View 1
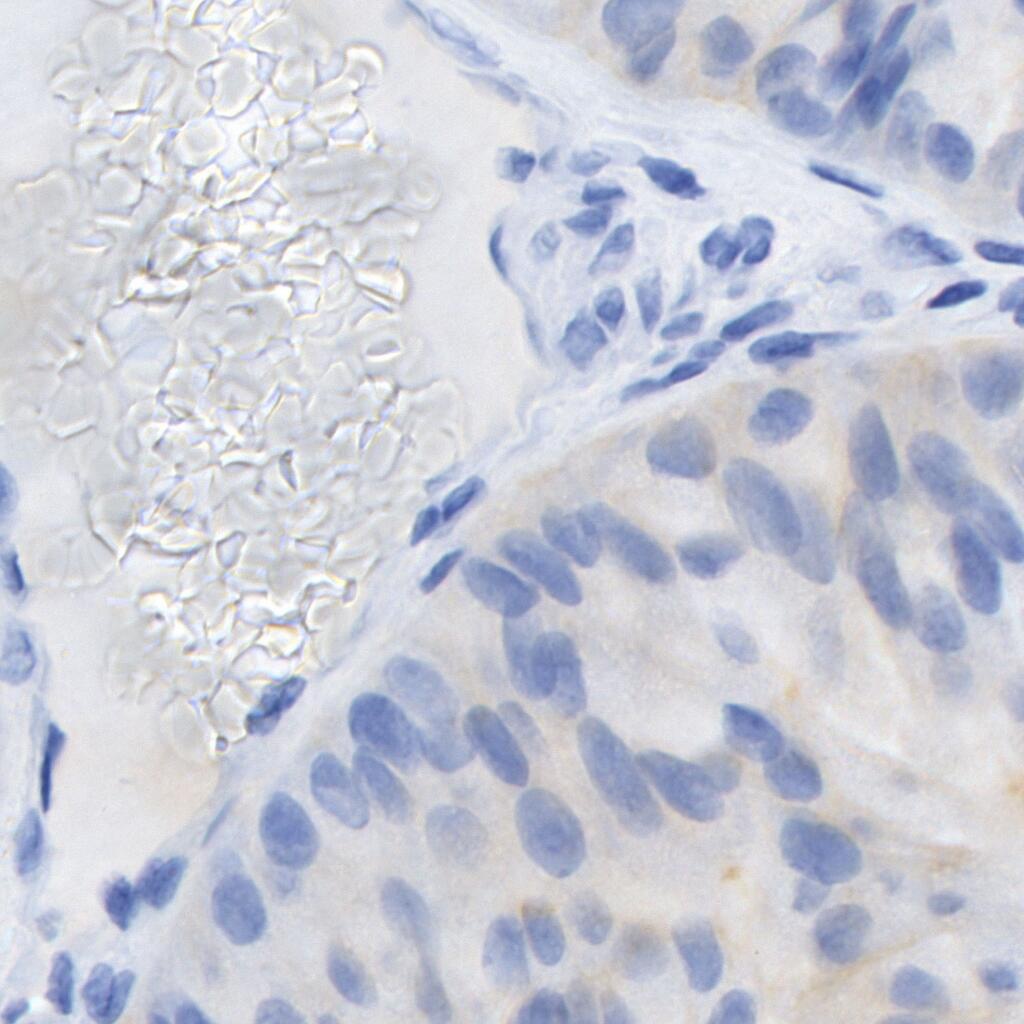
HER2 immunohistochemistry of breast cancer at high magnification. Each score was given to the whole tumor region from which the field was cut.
{"region_her2_score": "0", "interpretation": "negative"}
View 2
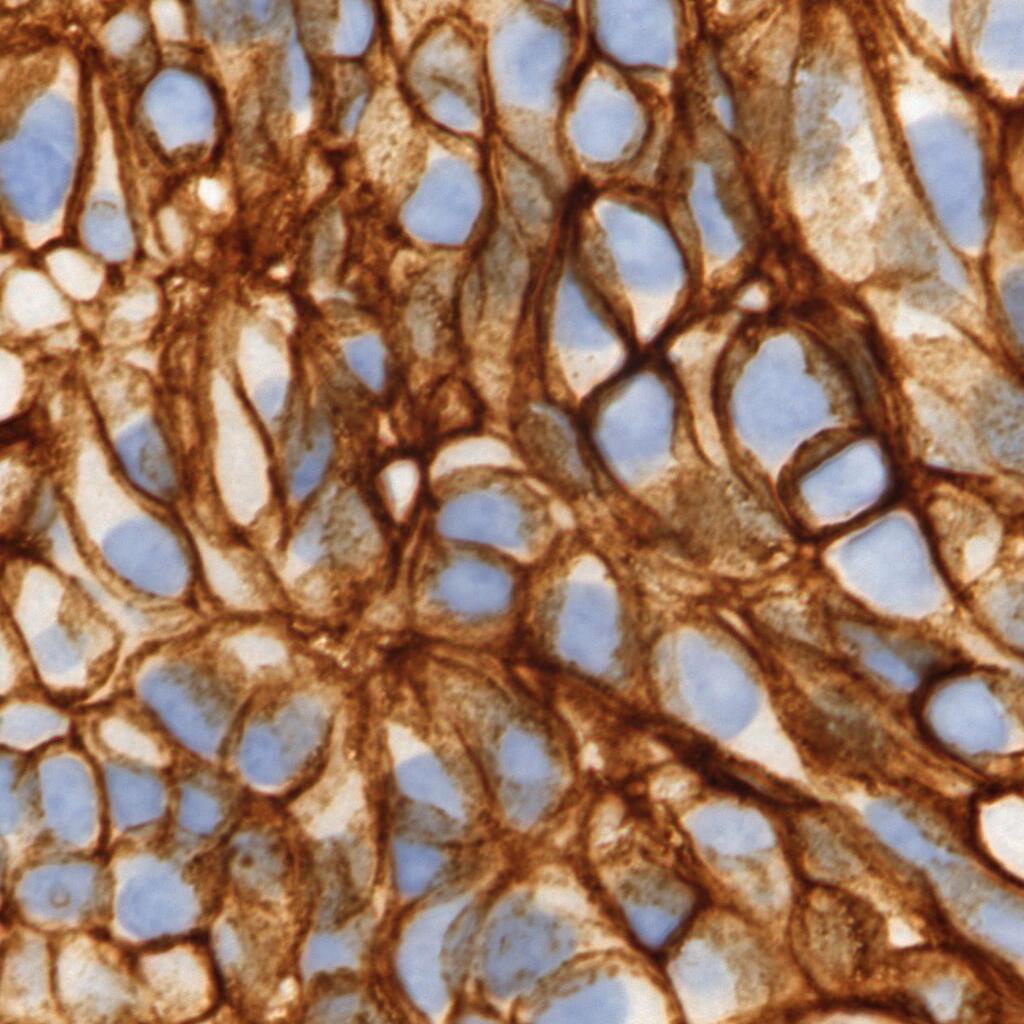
{"region_her2_score": "3+", "interpretation": "positive"}
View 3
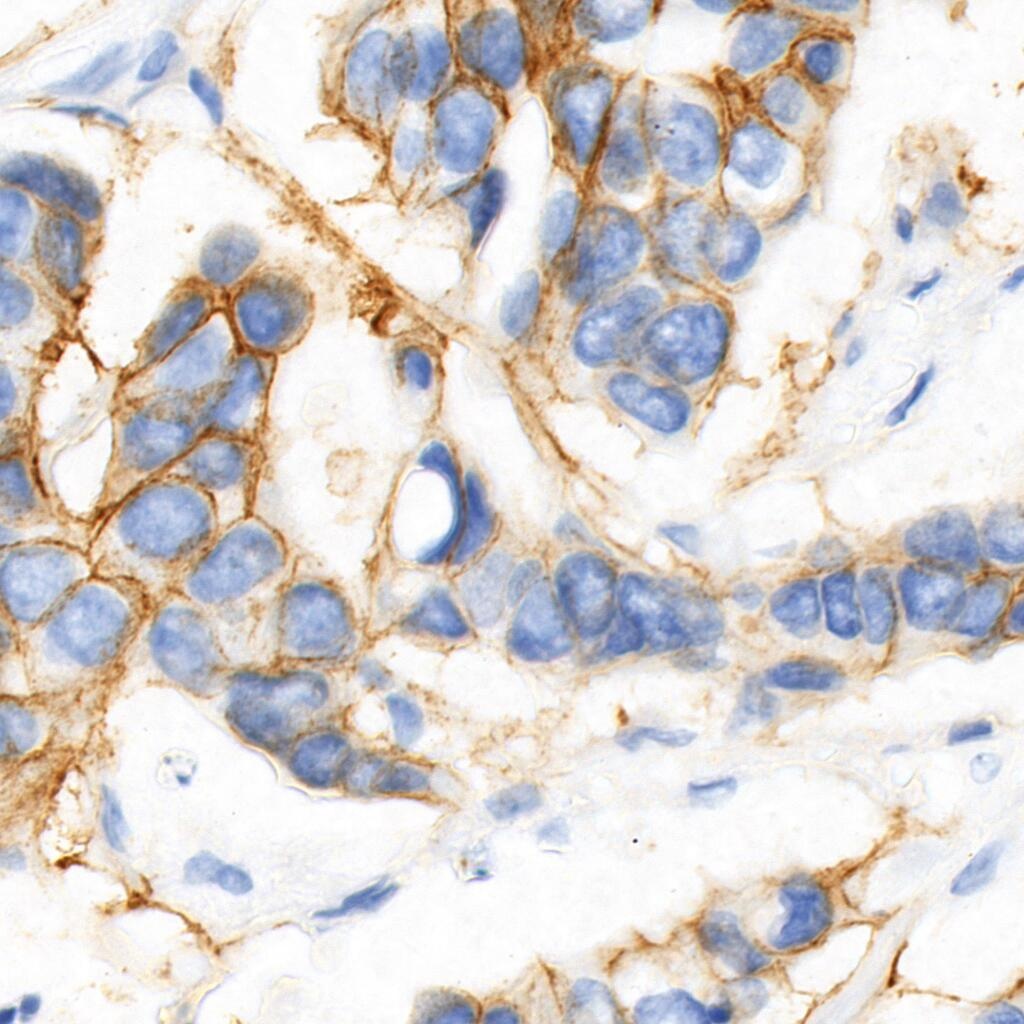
{"region_her2_score": "2+", "interpretation": "equivocal"}
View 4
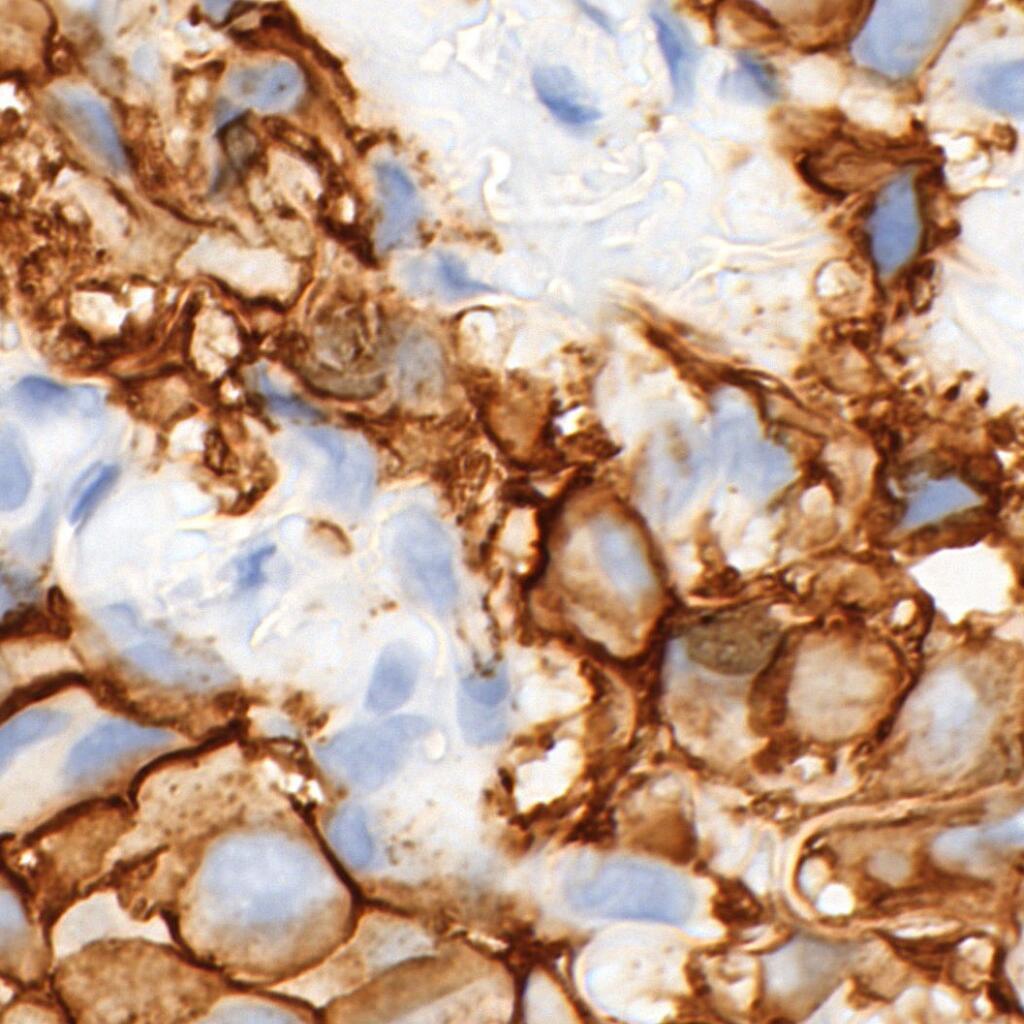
{"region_her2_ihc_score": "3+", "interpretation": "positive"}